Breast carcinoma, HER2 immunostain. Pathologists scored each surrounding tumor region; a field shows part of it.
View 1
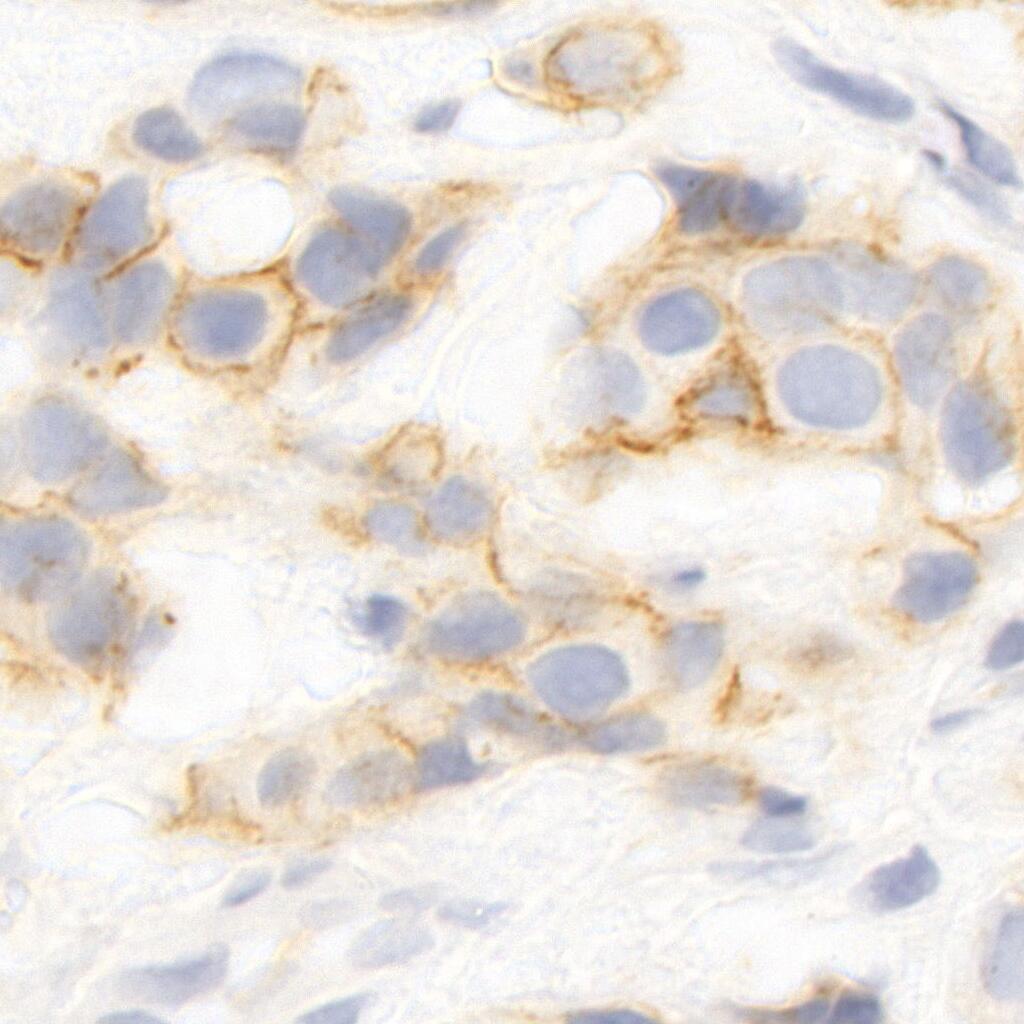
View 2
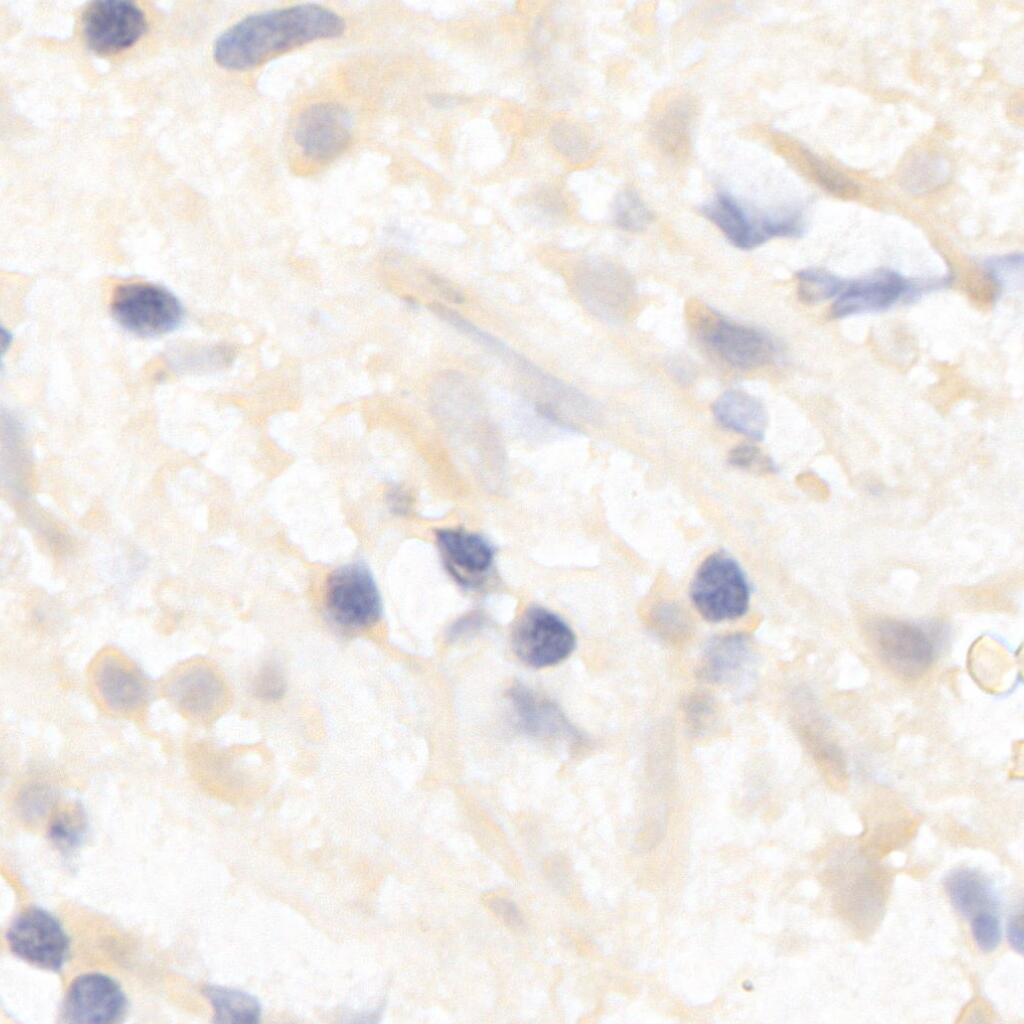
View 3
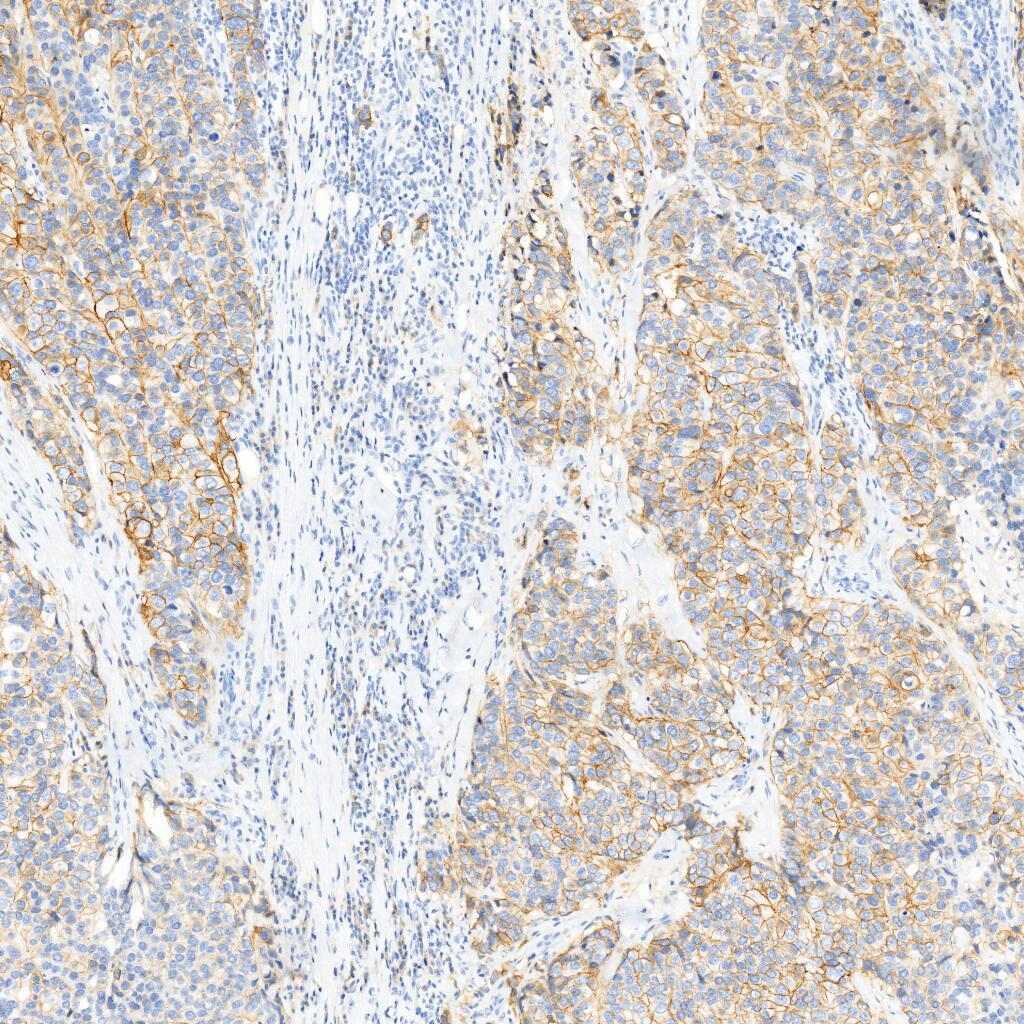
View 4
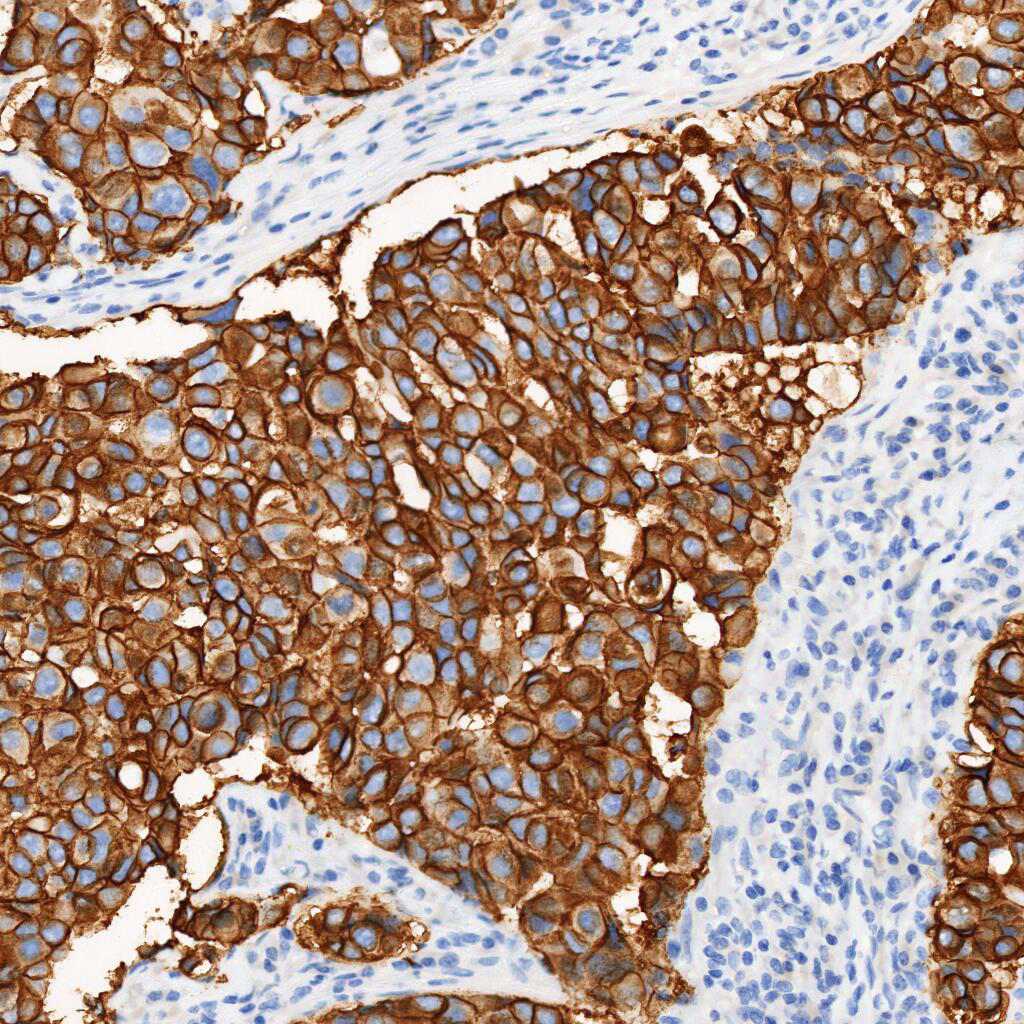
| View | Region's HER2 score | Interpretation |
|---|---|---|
| 1 | 1+ | negative |
| 2 | 0 | negative |
| 3 | 2+ | equivocal |
| 4 | 3+ | positive |